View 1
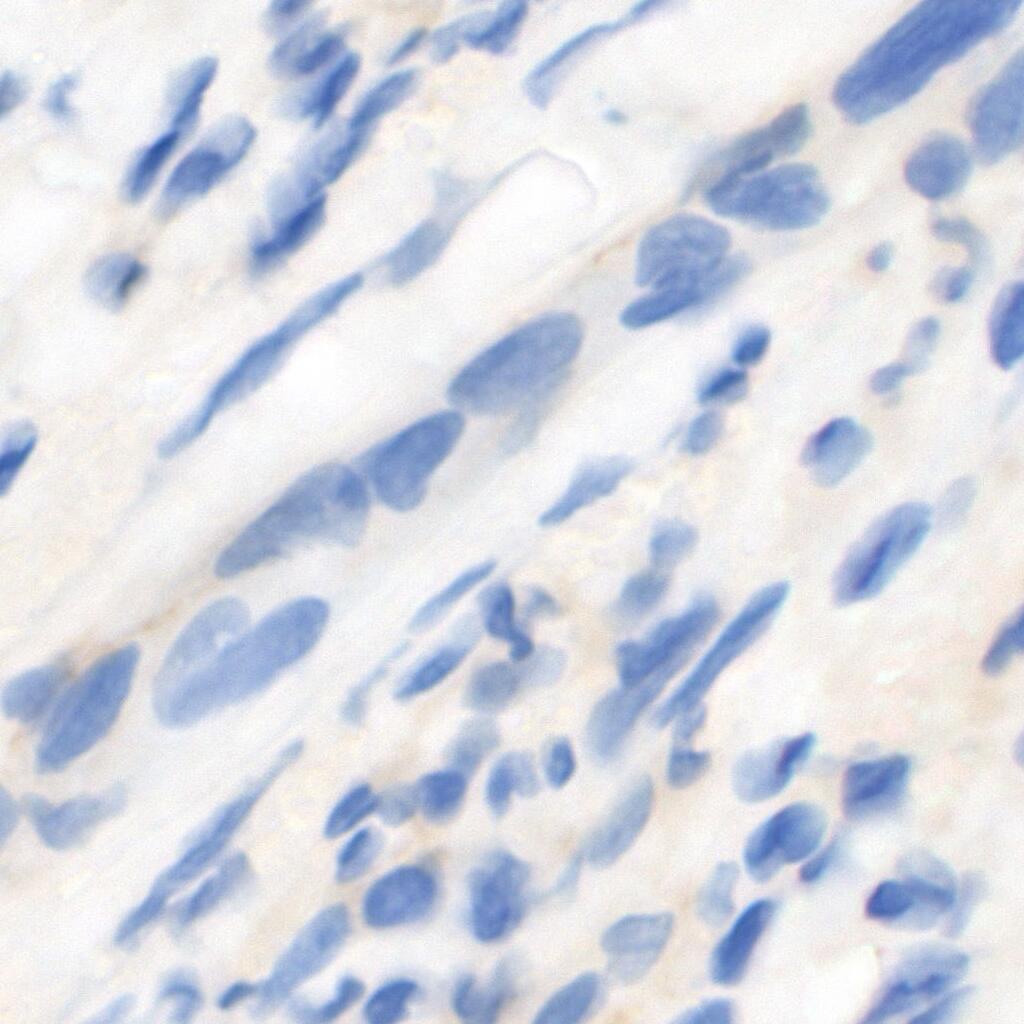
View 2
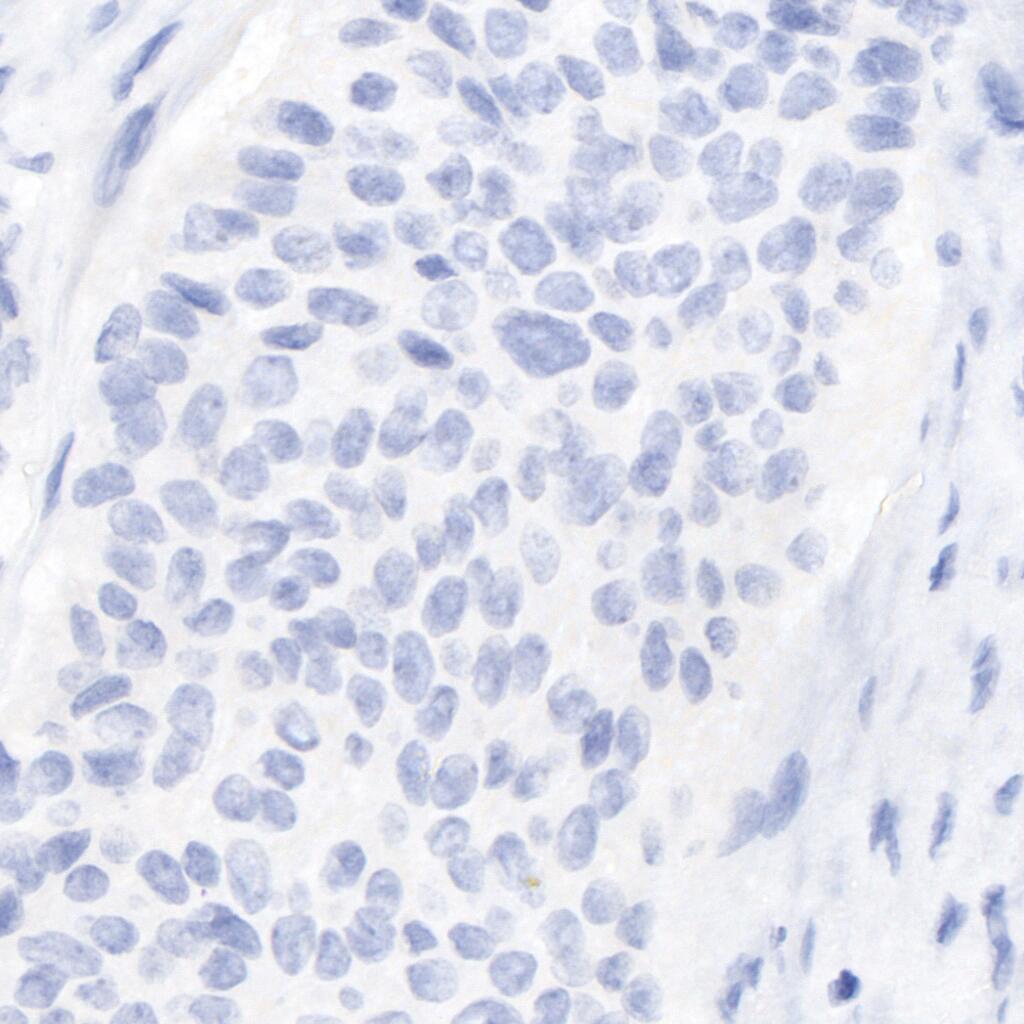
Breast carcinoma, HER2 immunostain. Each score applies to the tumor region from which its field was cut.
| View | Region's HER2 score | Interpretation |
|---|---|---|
| 1 | 0 | negative |
| 2 | 0 | negative |